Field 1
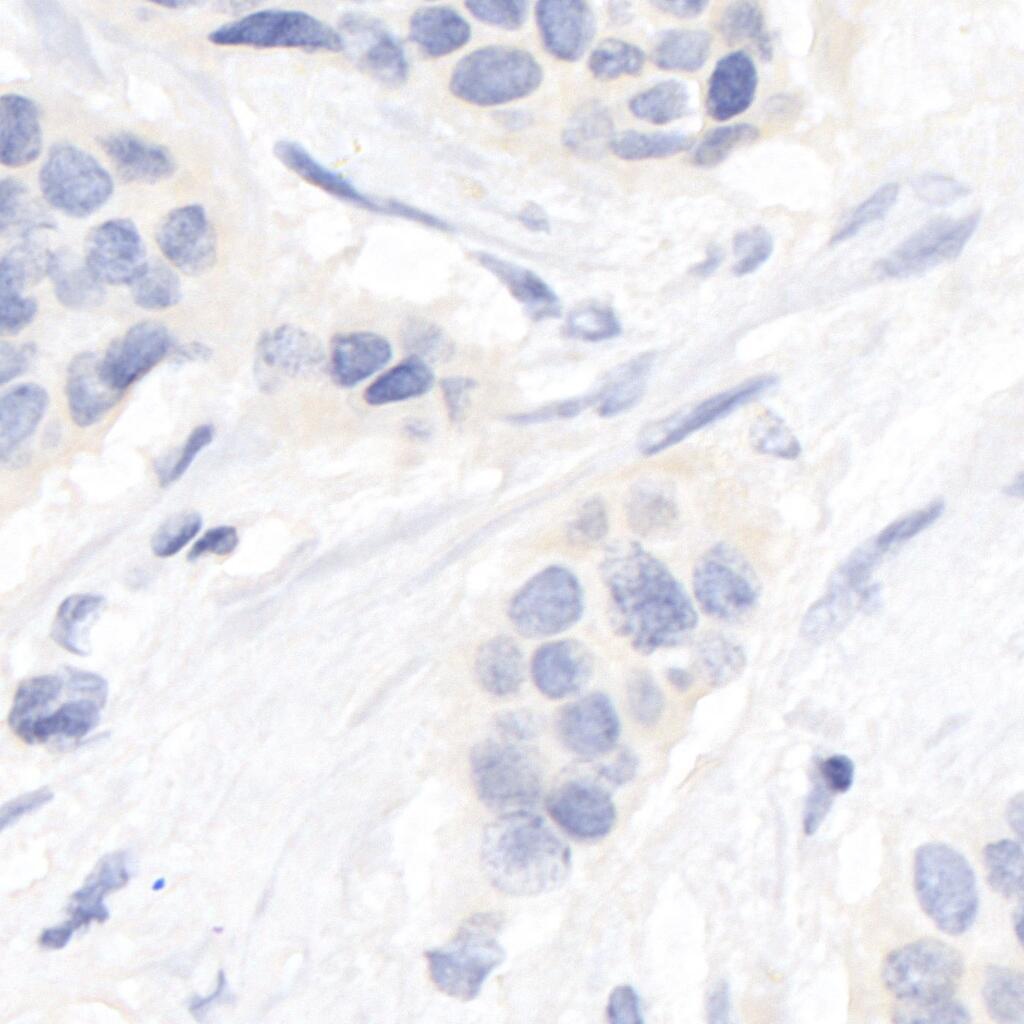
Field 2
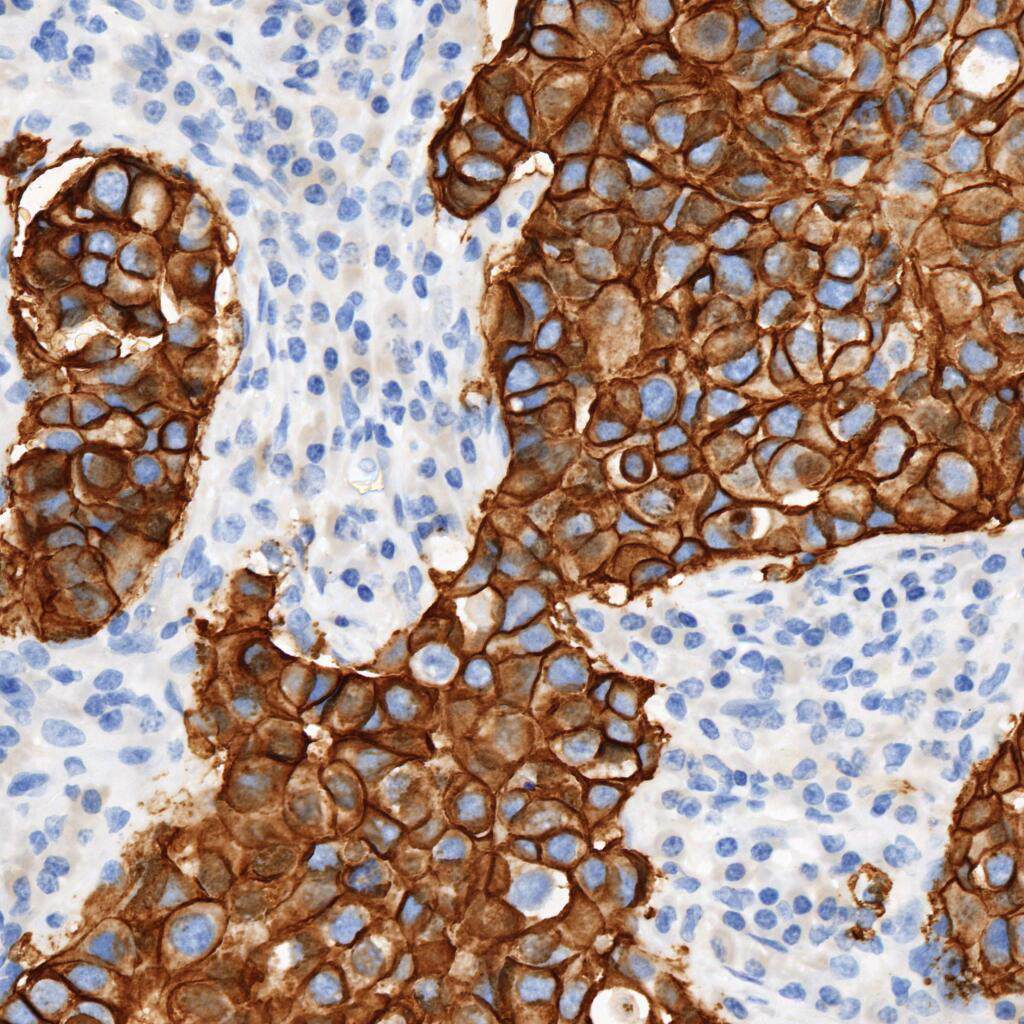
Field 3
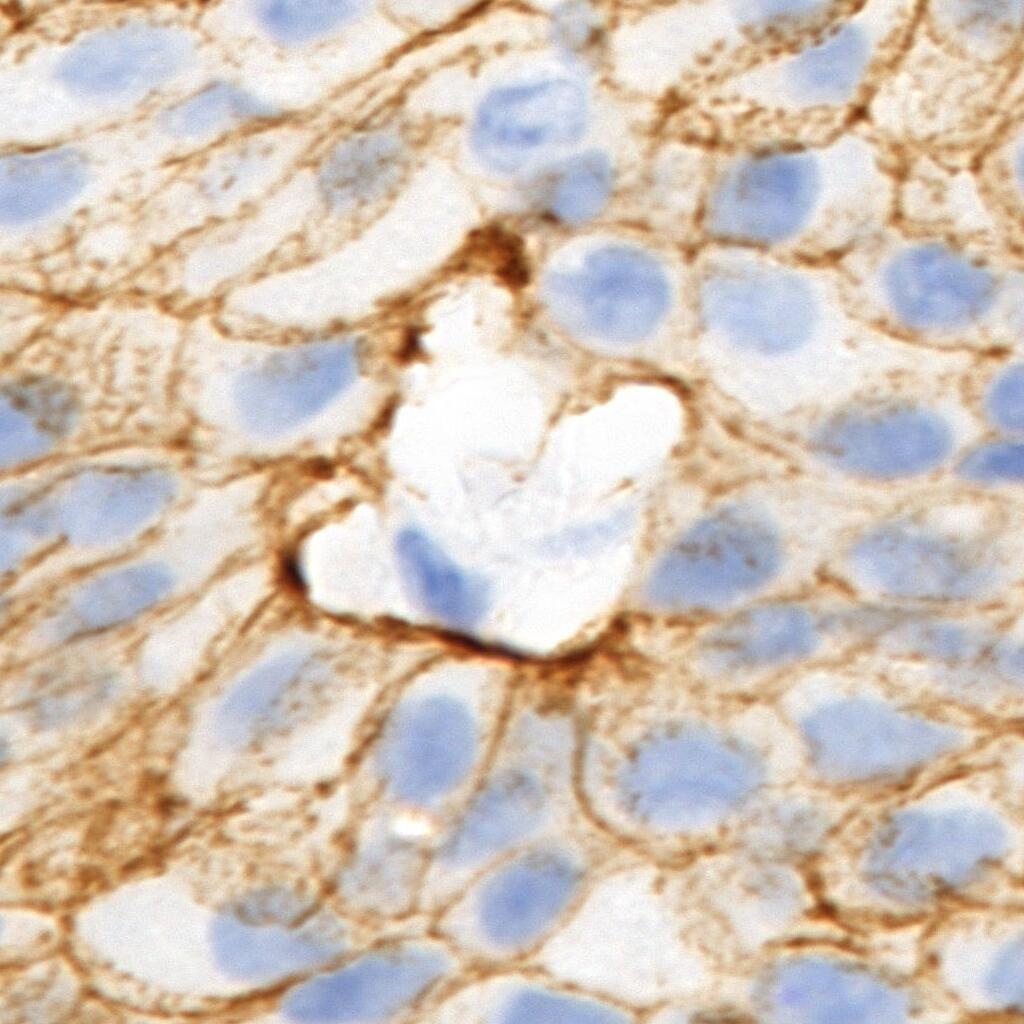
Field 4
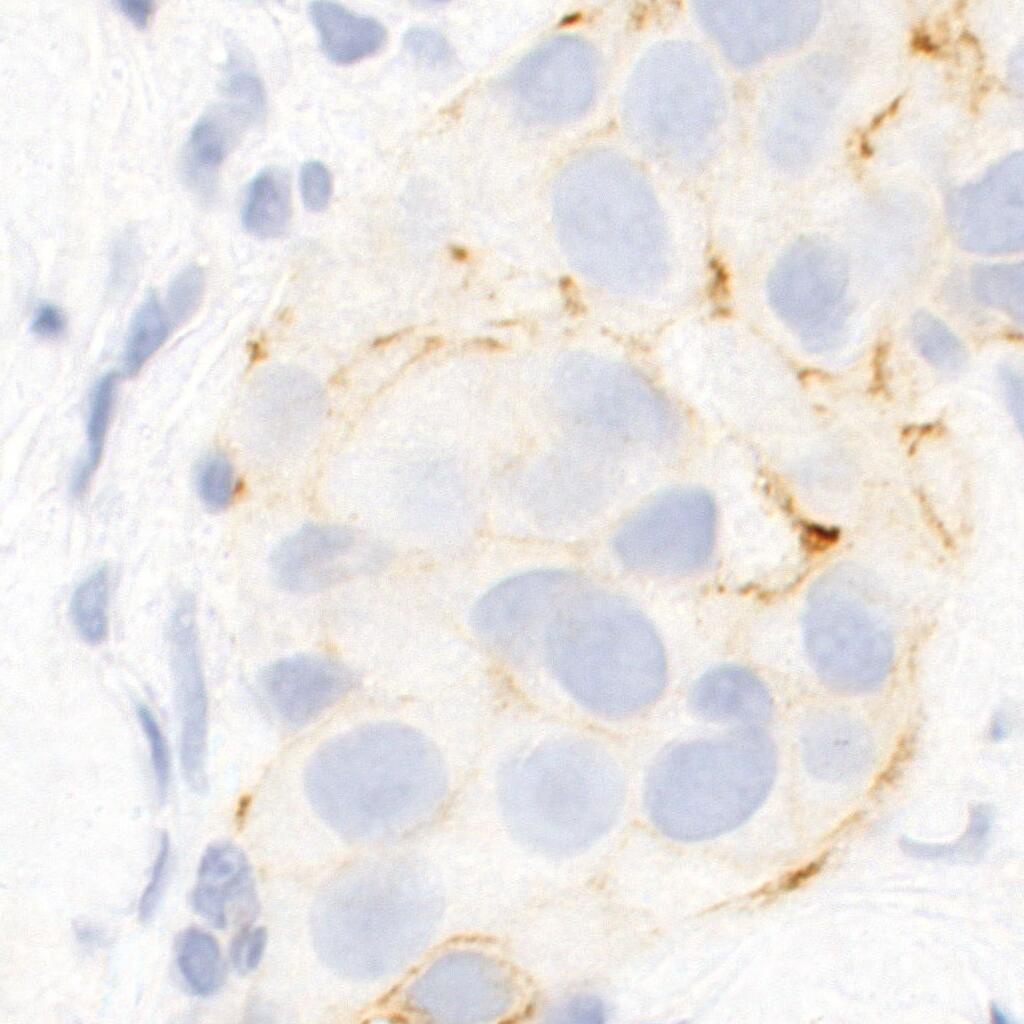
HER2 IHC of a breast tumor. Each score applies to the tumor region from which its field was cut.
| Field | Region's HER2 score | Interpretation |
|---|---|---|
| 1 | 0 | negative |
| 2 | 3+ | positive |
| 3 | 2+ | equivocal |
| 4 | 1+ | negative |